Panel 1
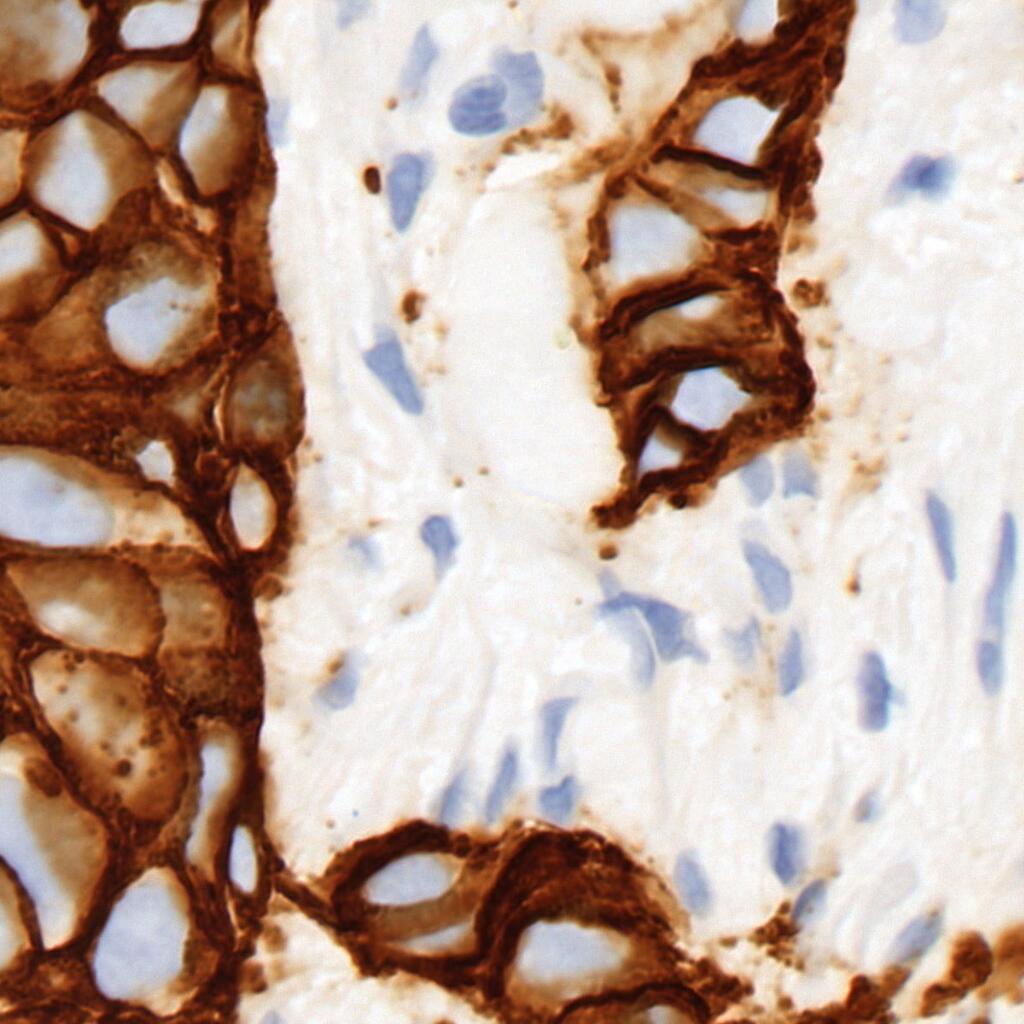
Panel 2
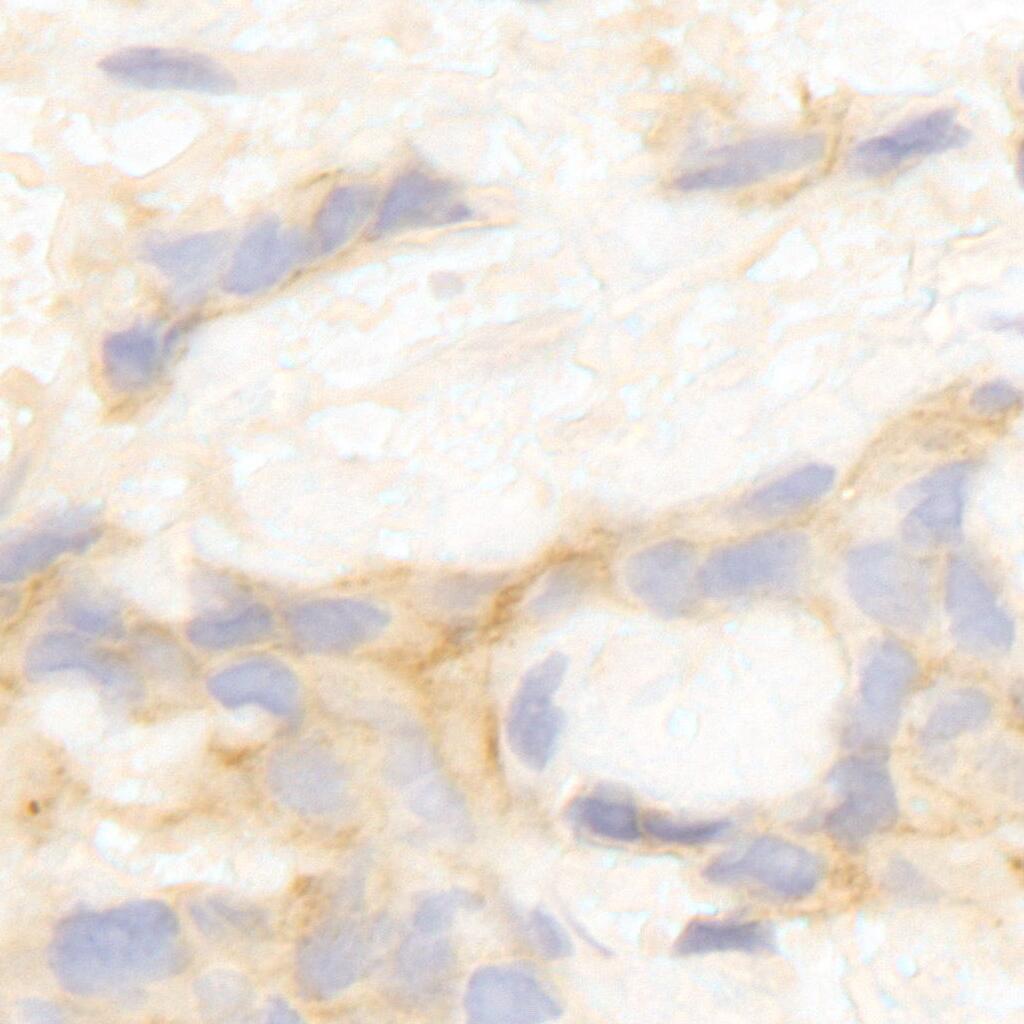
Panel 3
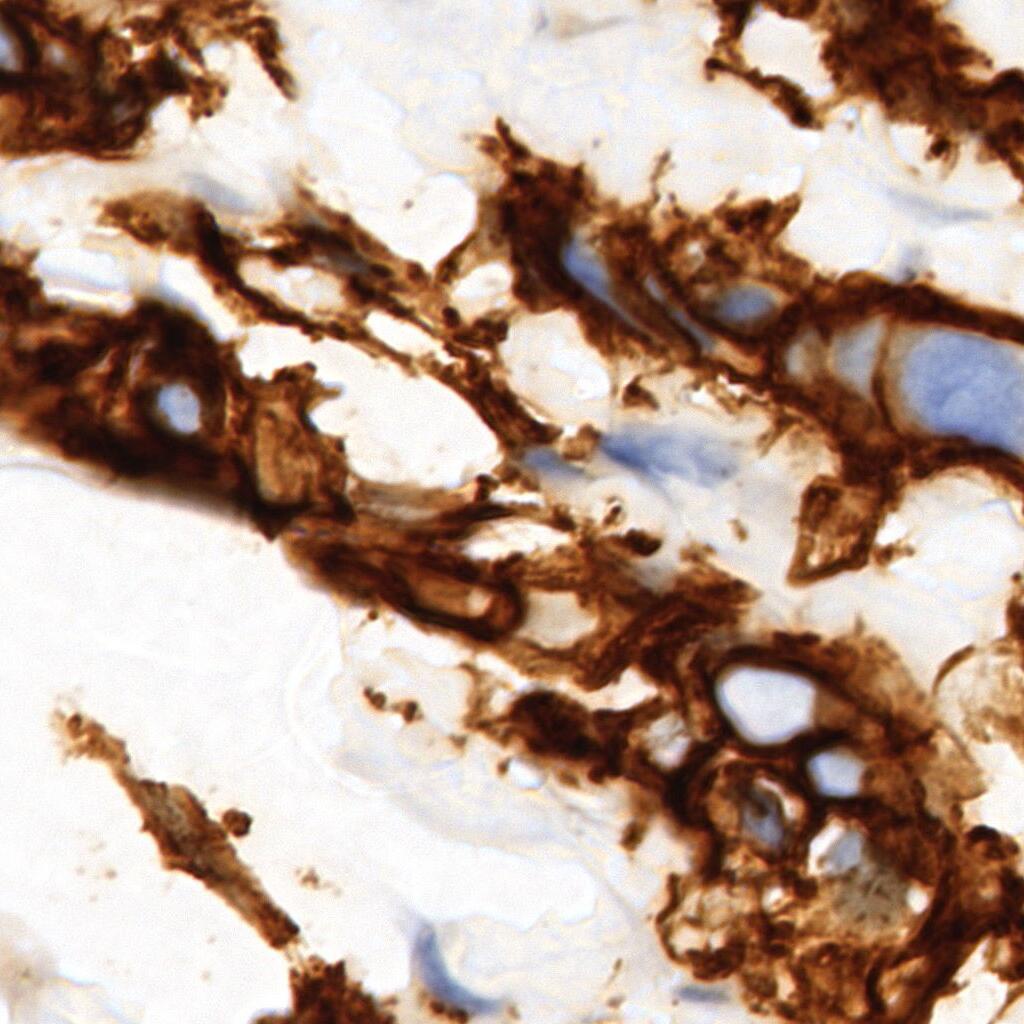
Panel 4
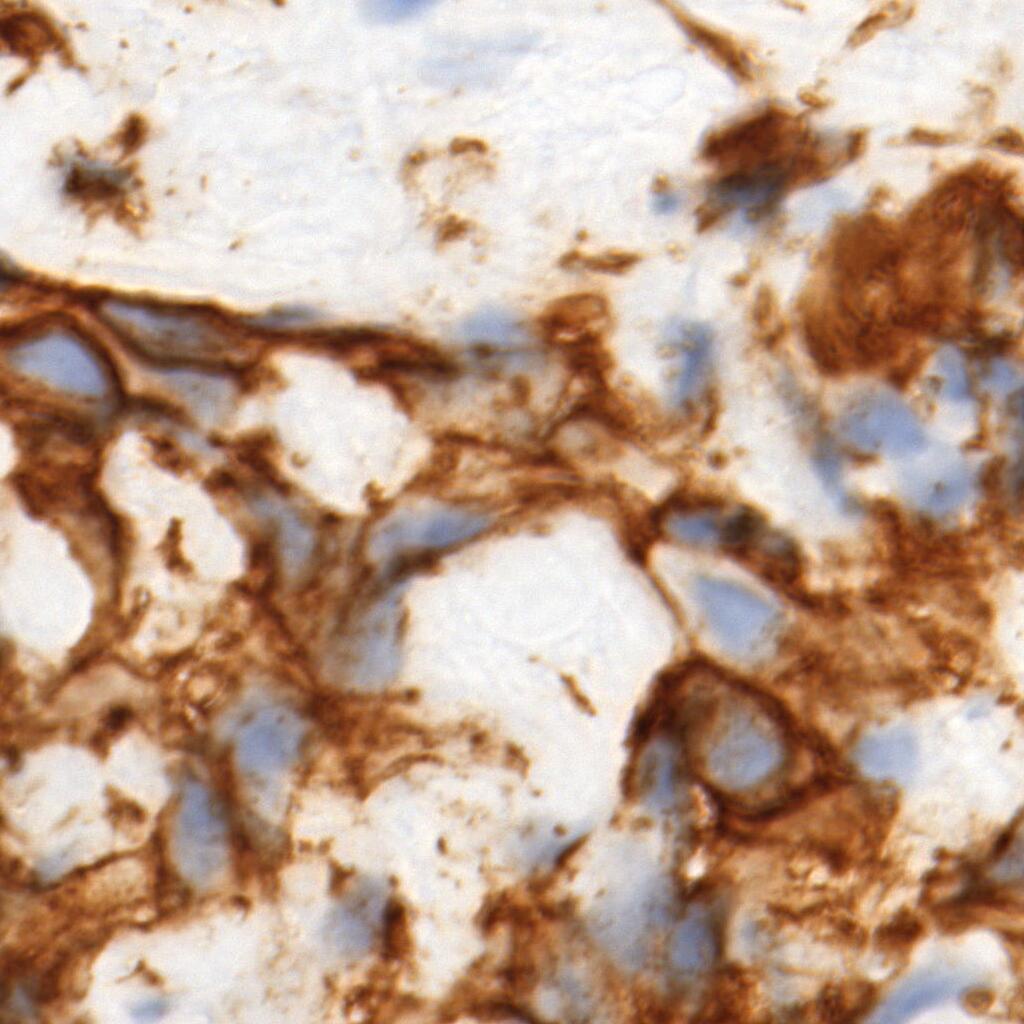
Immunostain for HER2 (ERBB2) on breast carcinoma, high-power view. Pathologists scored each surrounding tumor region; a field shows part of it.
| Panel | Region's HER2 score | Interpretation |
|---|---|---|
| 1 | 3+ | positive |
| 2 | 1+ | negative |
| 3 | 3+ | positive |
| 4 | 3+ | positive |